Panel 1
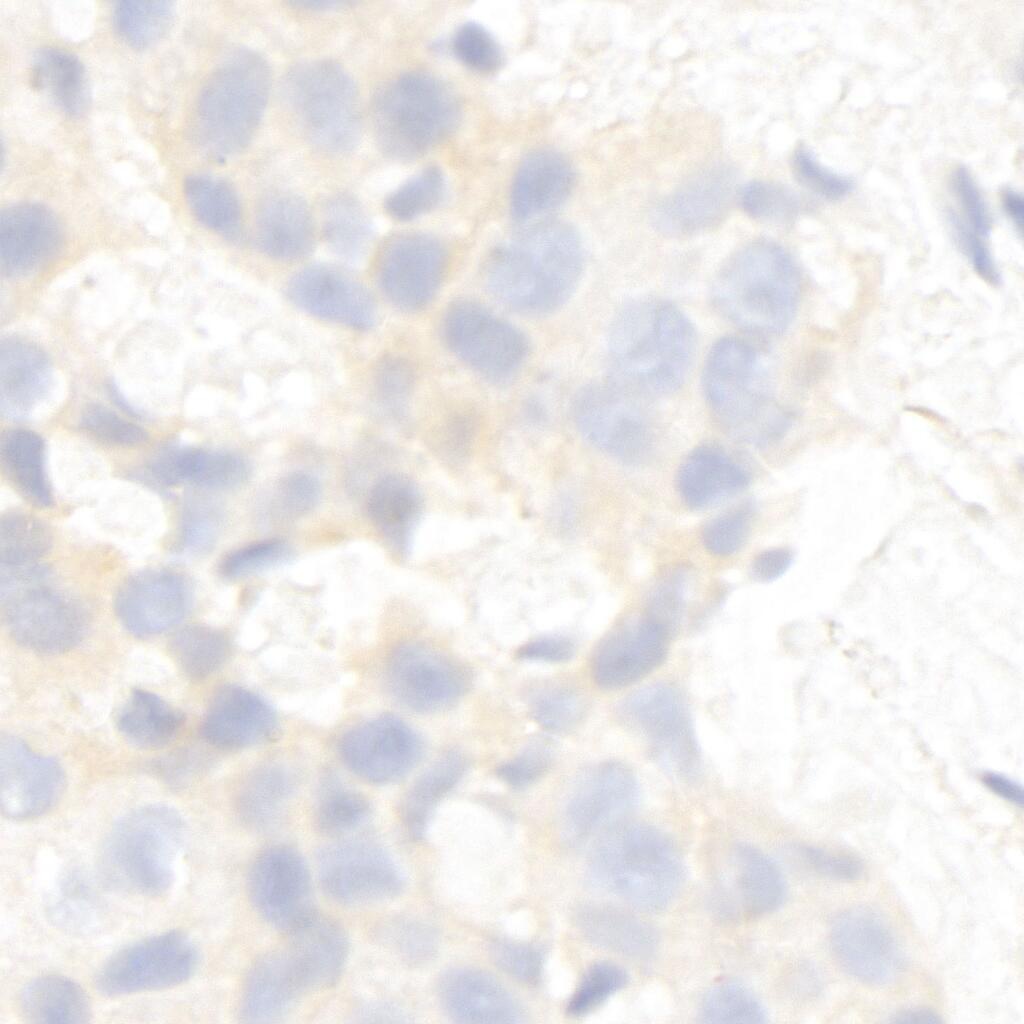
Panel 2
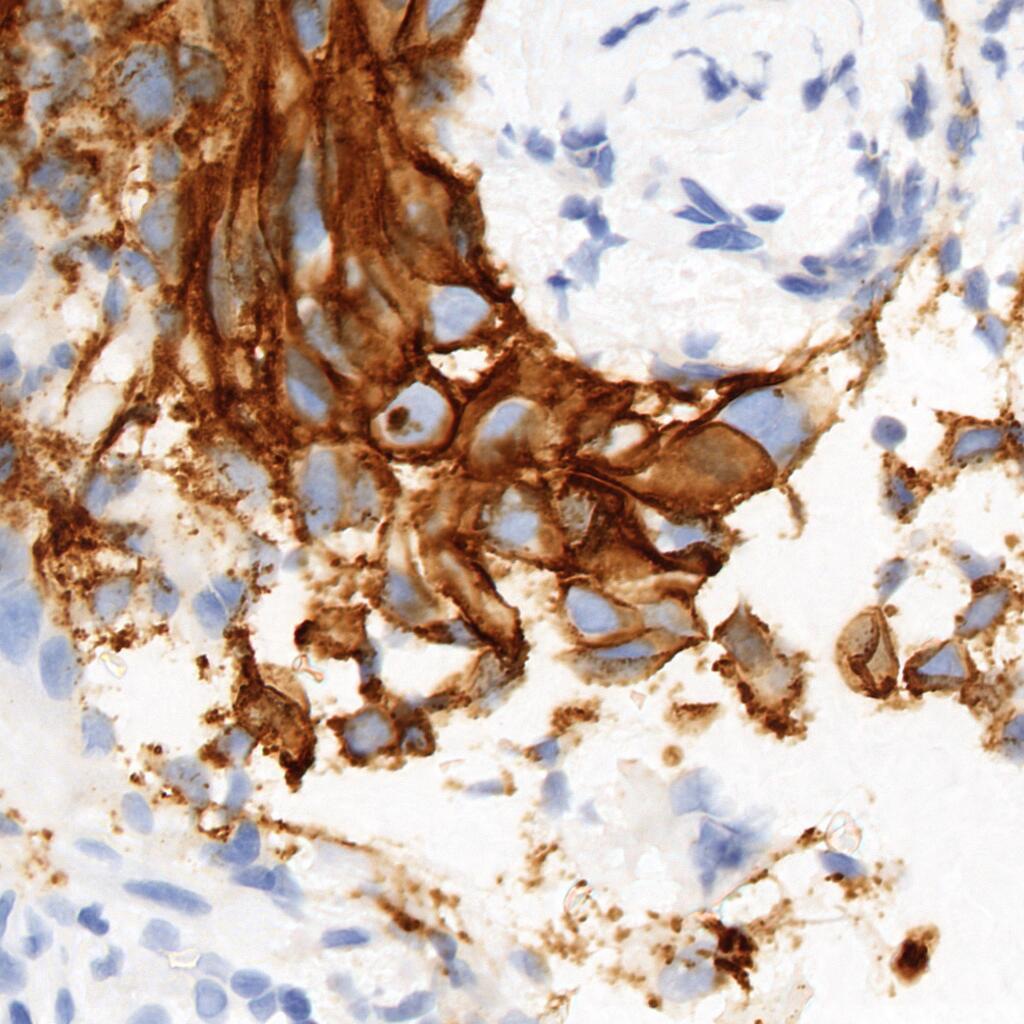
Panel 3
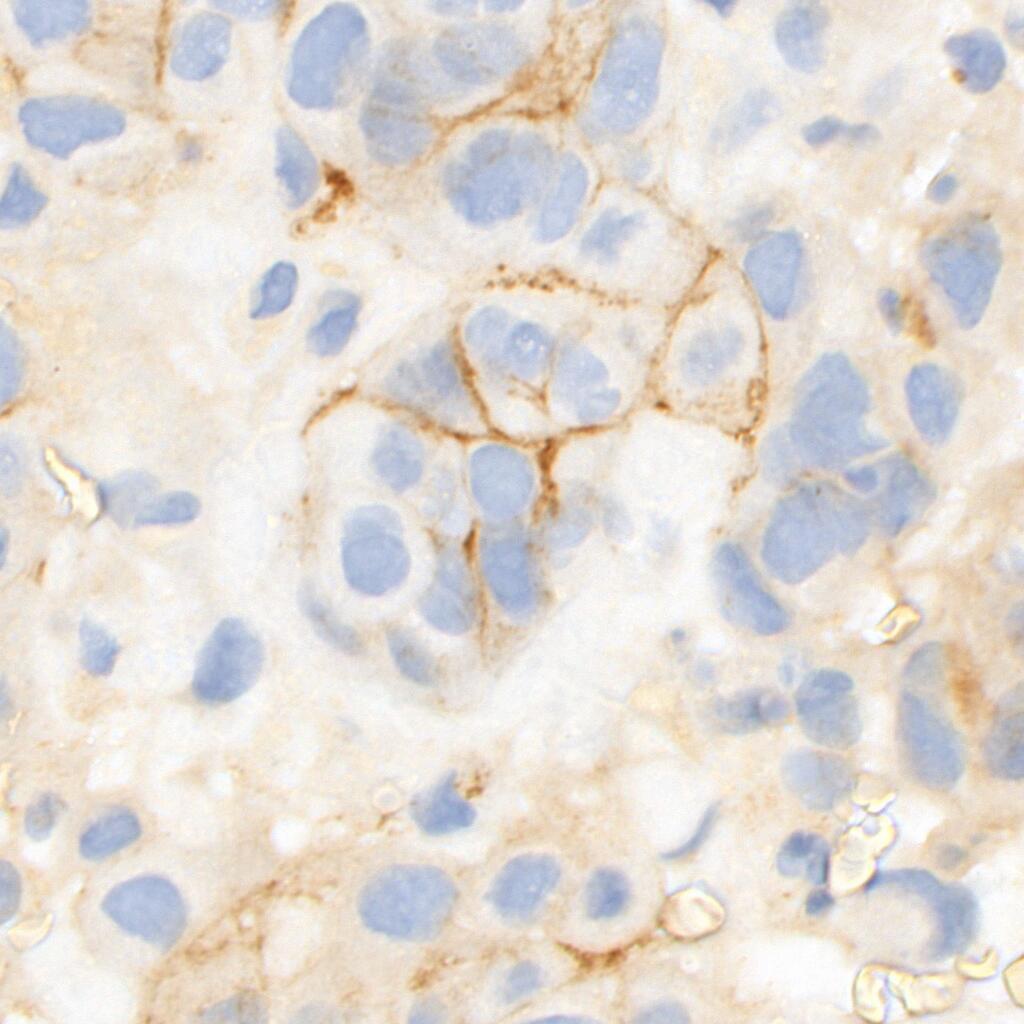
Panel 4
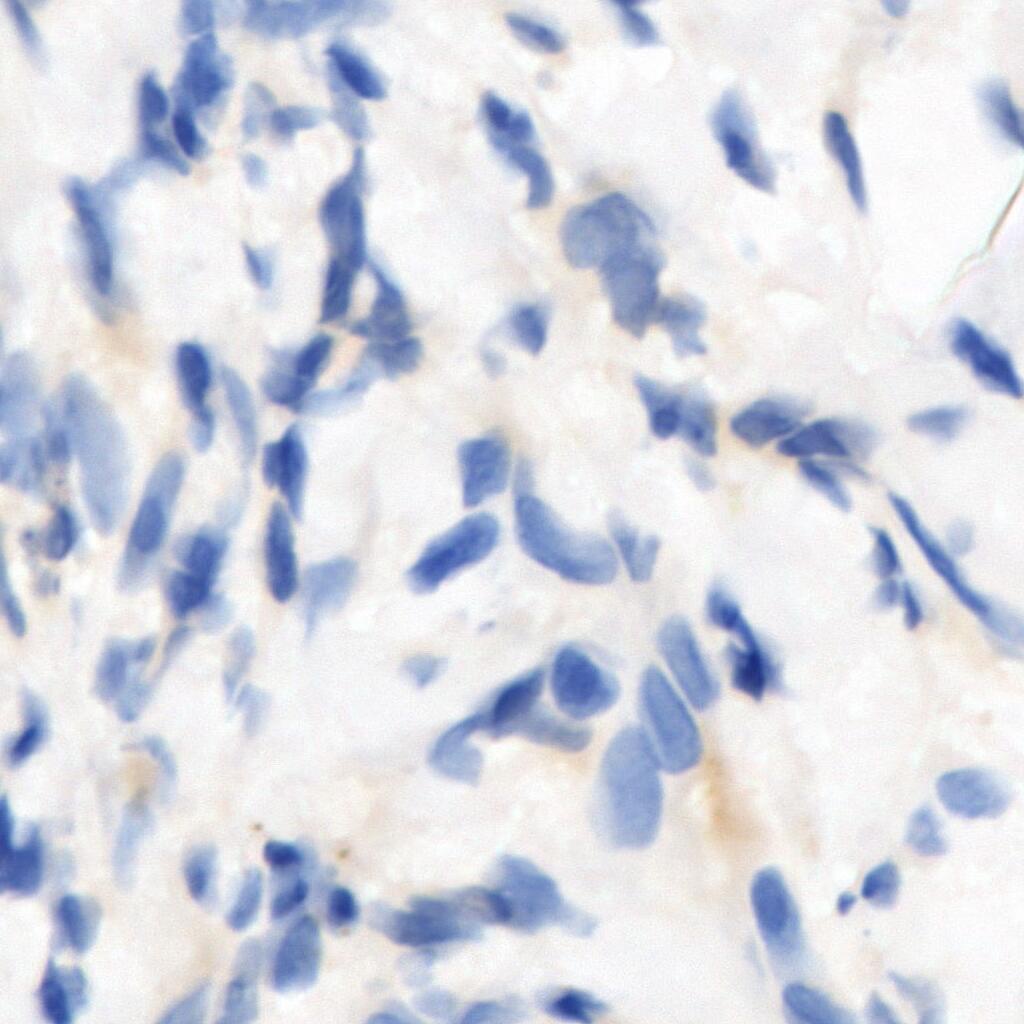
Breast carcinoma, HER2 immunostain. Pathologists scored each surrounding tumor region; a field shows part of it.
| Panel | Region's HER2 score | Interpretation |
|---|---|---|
| 1 | 0 | negative |
| 2 | 3+ | positive |
| 3 | 1+ | negative |
| 4 | 0 | negative |